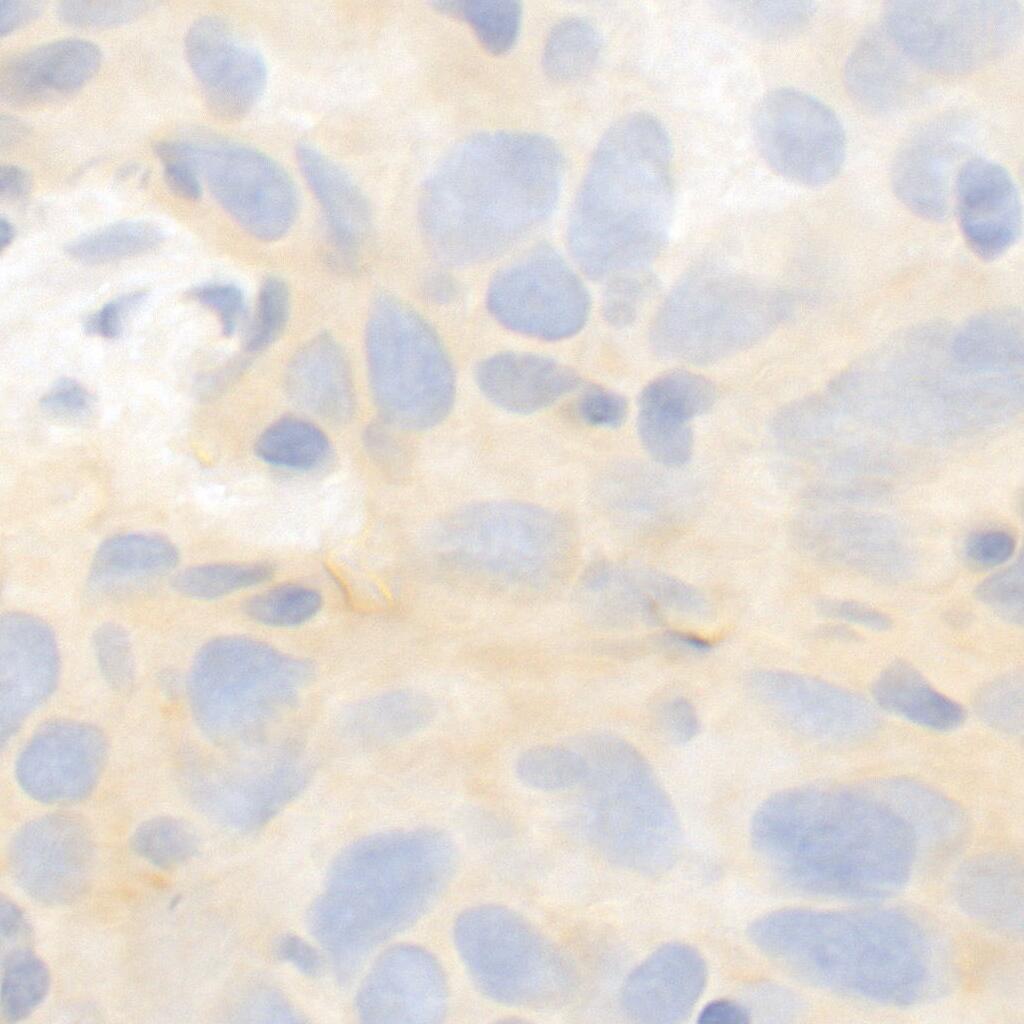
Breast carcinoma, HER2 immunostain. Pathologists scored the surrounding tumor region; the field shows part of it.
The region is negative for HER2 by immunohistochemistry (score 1+).